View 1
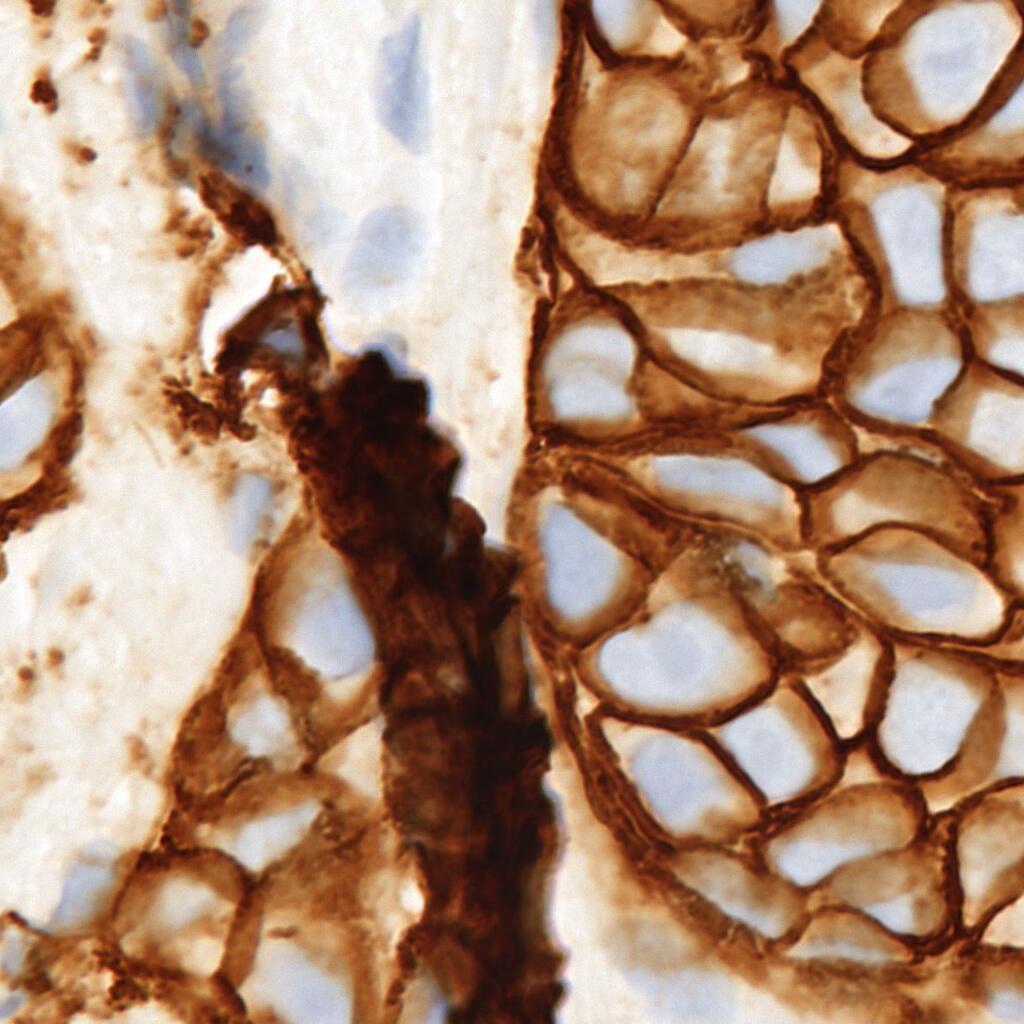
Breast cancer tissue stained for HER2.
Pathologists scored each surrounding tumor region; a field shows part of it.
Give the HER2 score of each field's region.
The region is positive for HER2 by immunohistochemistry (score 3+).
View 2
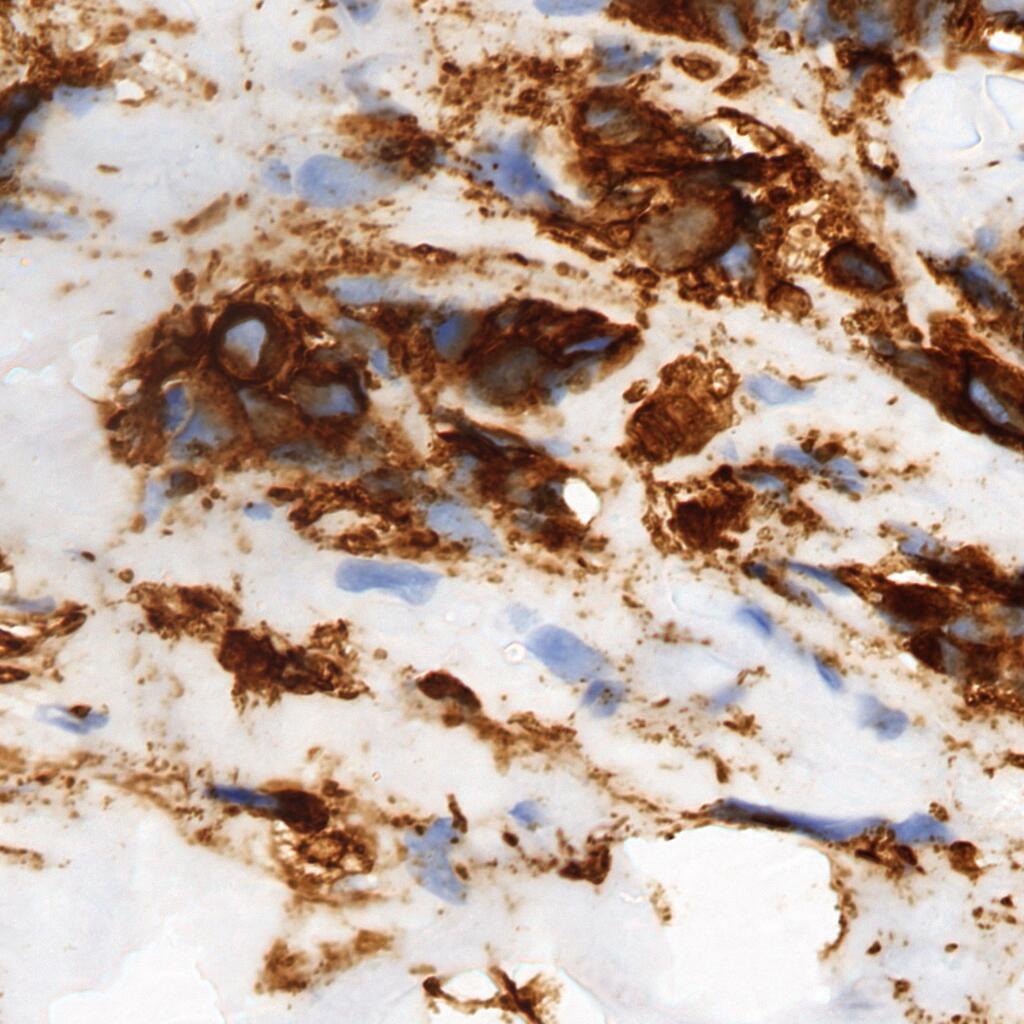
The region scores 3+, which is positive.